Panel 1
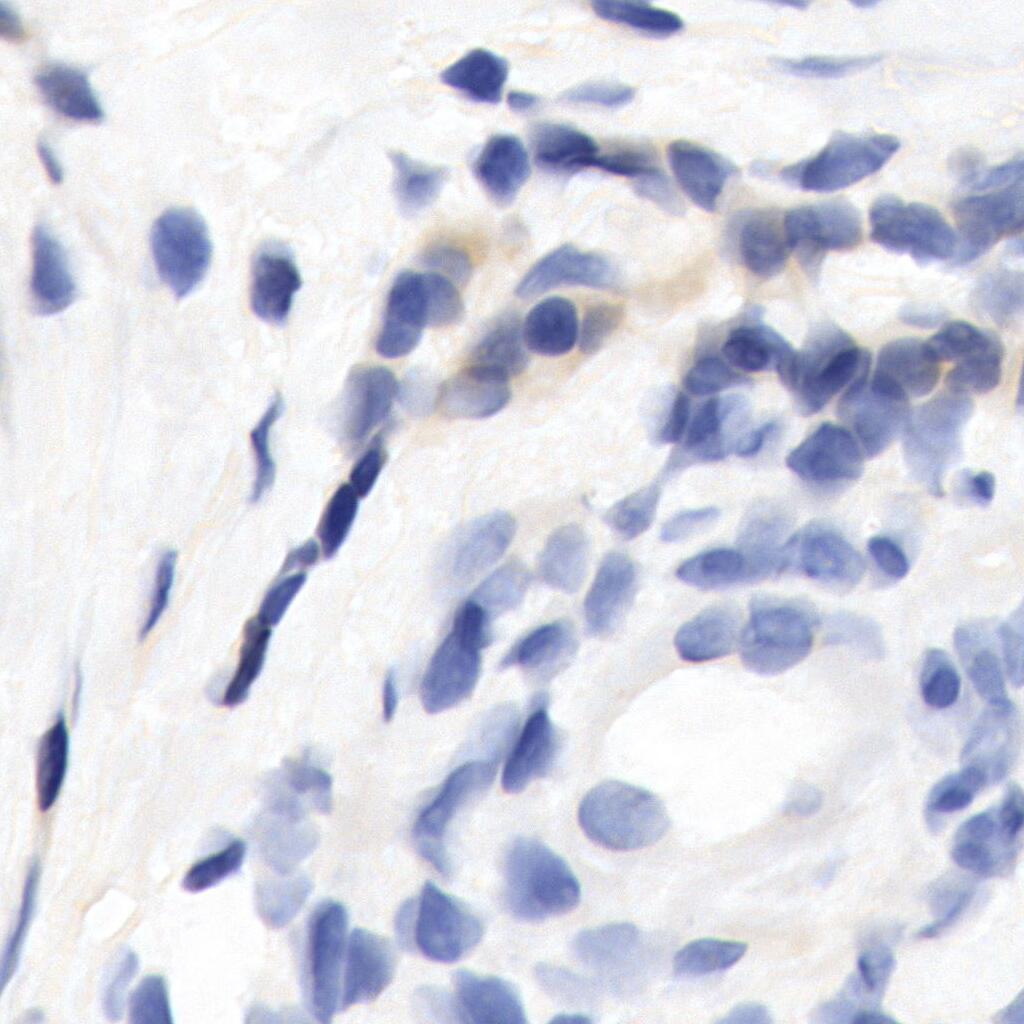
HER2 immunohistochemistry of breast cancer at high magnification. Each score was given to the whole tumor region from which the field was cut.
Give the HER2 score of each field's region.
The region is negative for HER2 by immunohistochemistry (score 0). A patient's HER2 score is read over the whole tumor, not one field.
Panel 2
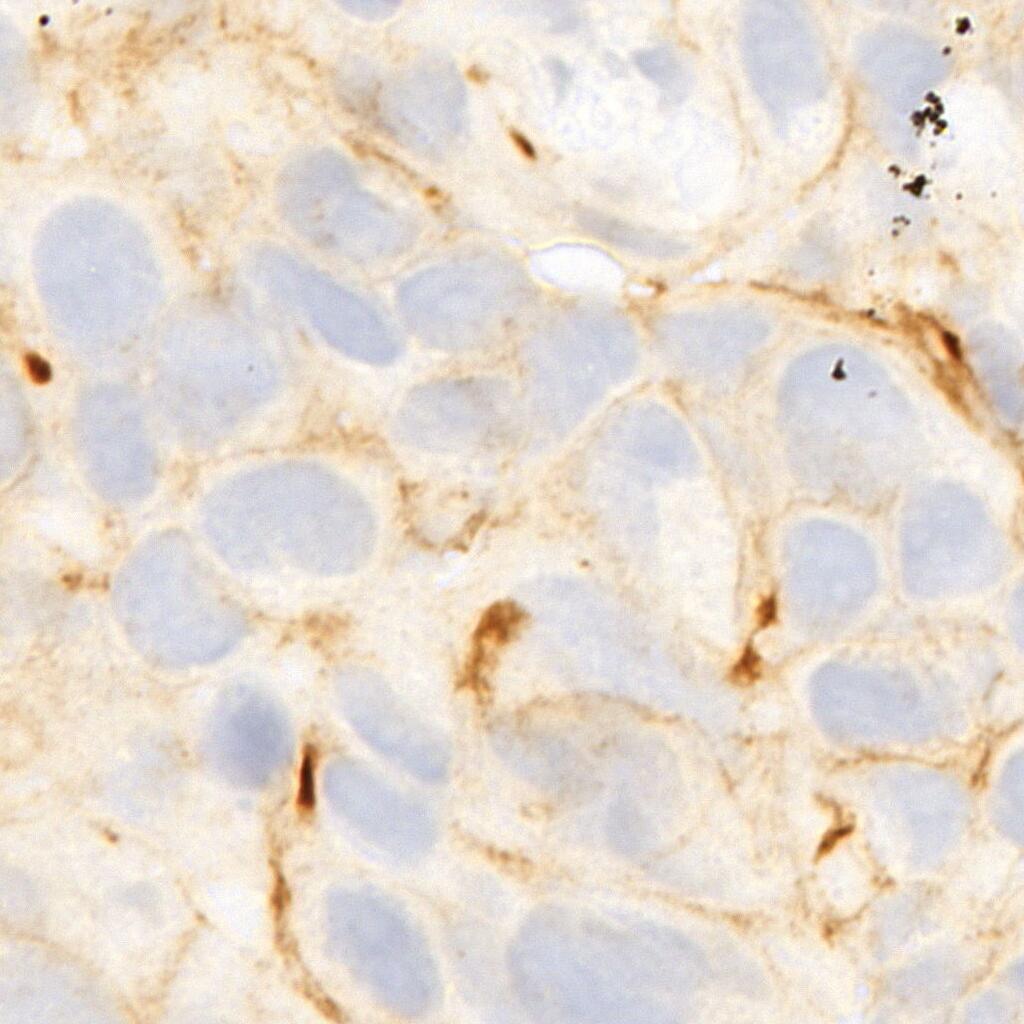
IHC score of the tumor region: 1+, negative. This score means faint or weak, incomplete membrane staining.
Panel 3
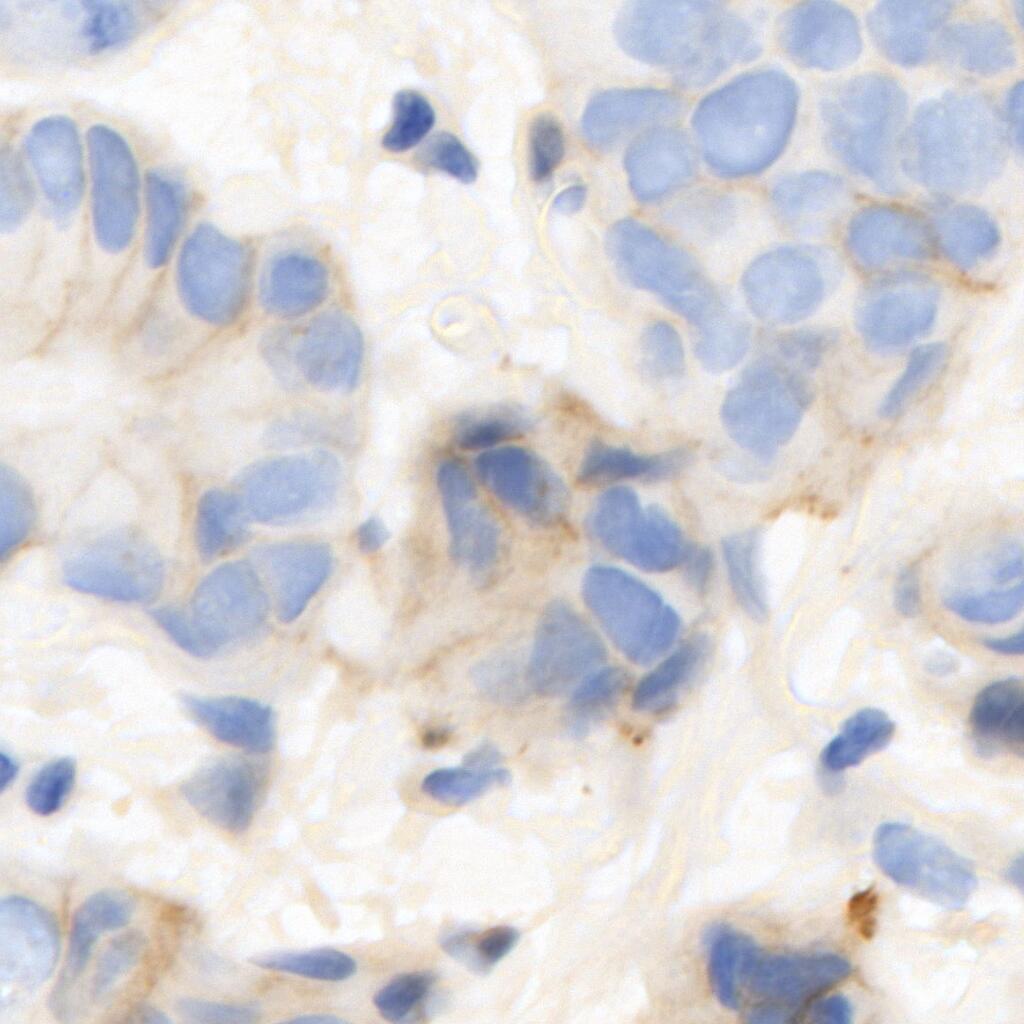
The region scores 1+, which is negative.
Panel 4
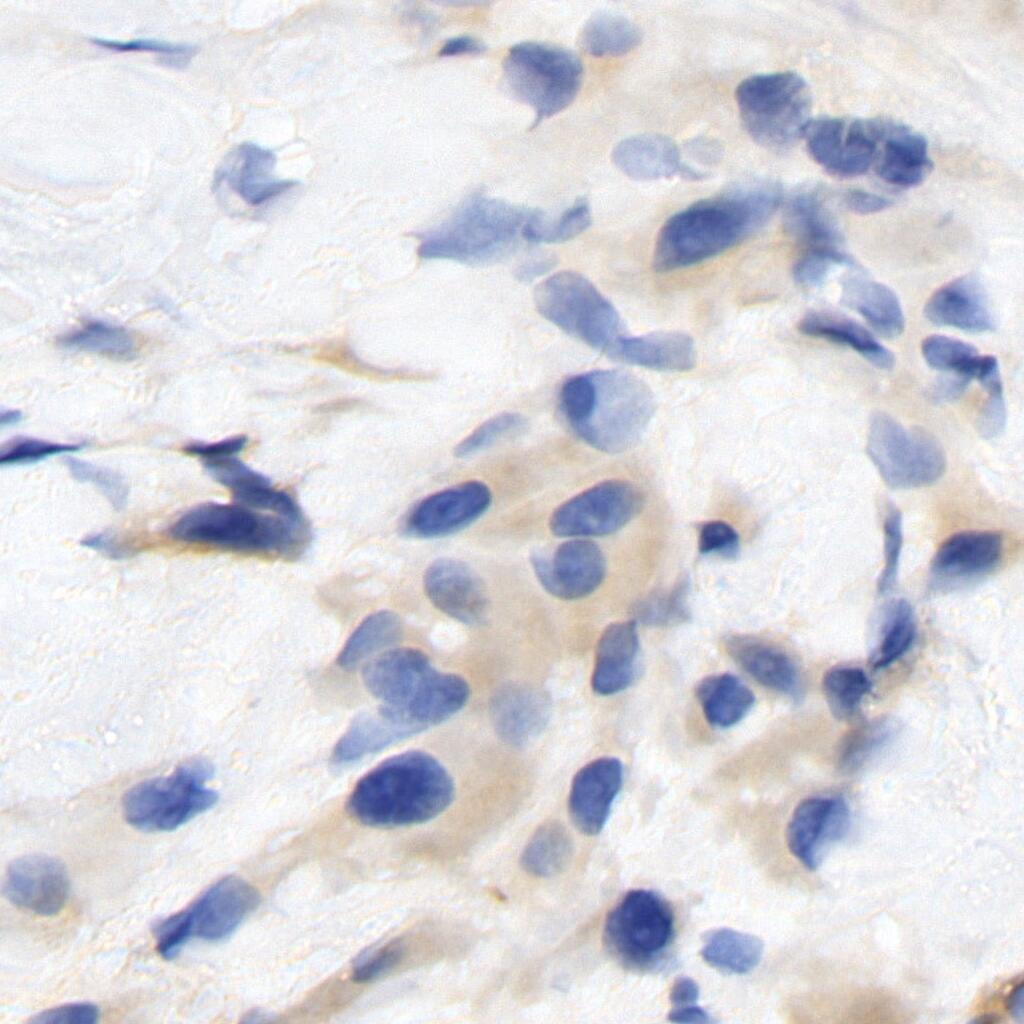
Region's HER2 IHC score: 0 (negative).